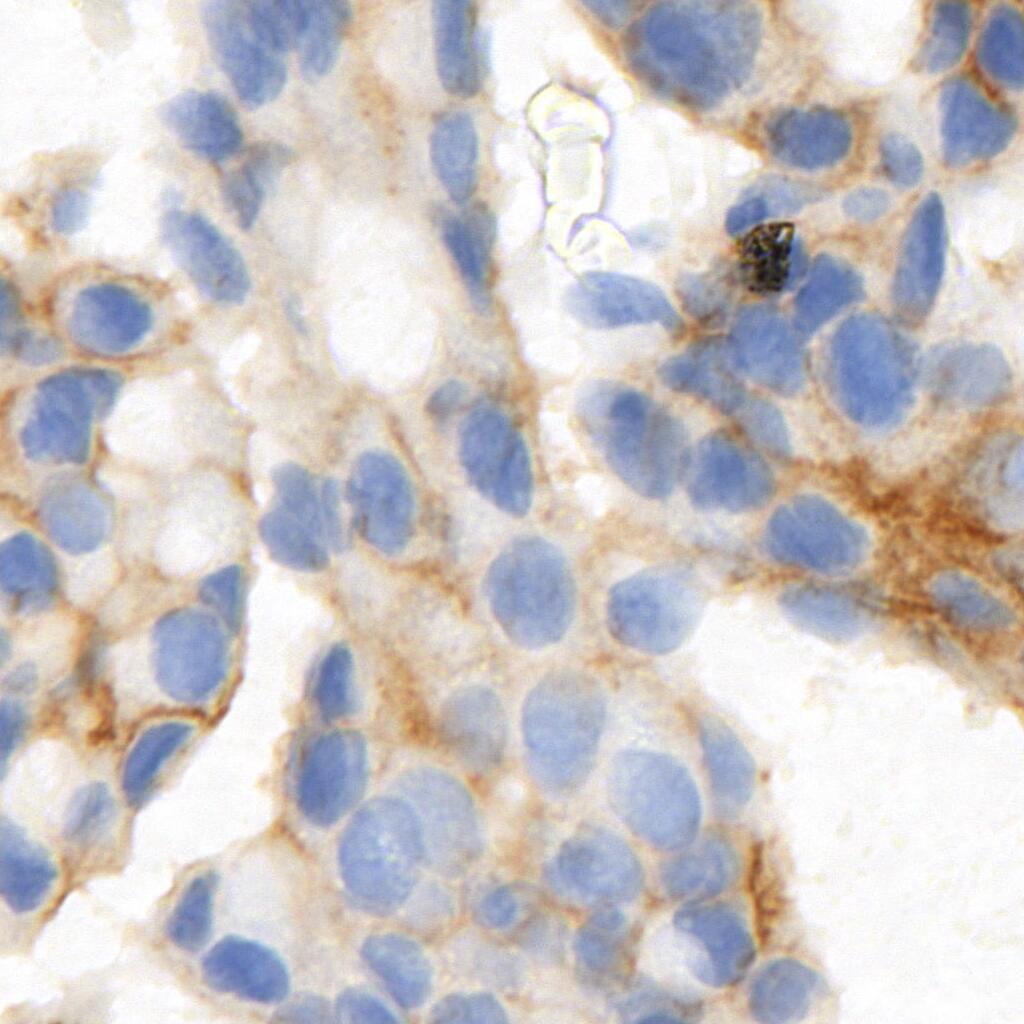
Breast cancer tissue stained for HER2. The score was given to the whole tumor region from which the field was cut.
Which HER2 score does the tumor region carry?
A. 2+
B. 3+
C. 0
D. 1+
D. 1+